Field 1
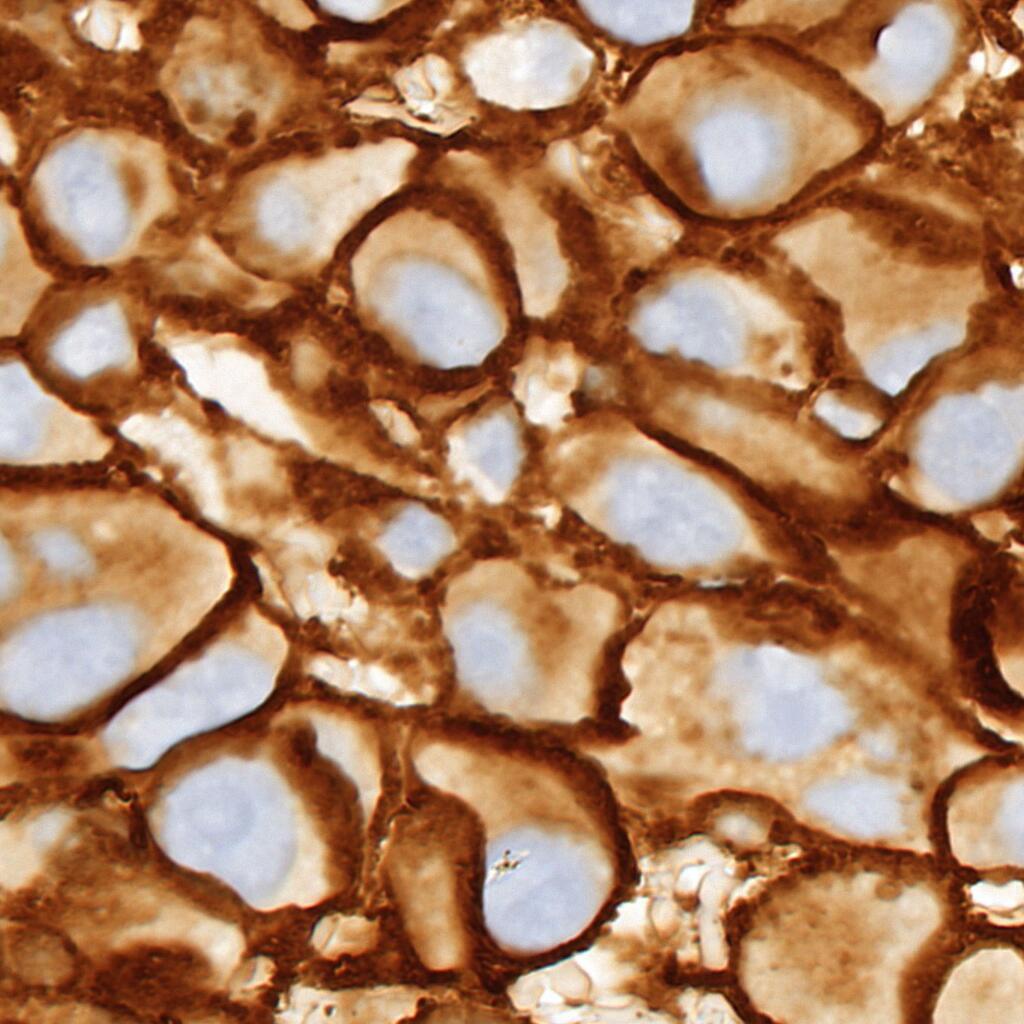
Breast carcinoma, HER2 immunostain.
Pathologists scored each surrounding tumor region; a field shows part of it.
{"region_her2_score": "3+", "interpretation": "positive"}
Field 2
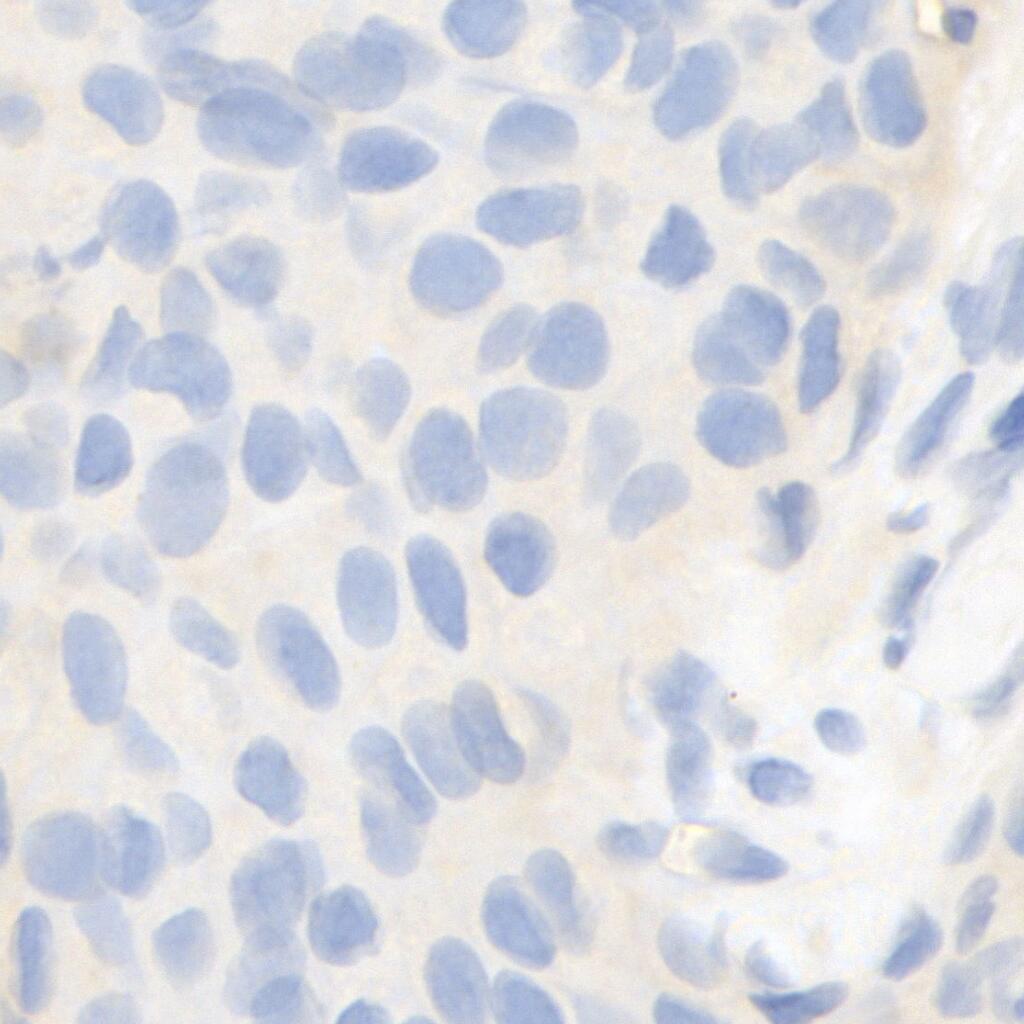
{"region_her2_score": "0", "interpretation": "negative"}